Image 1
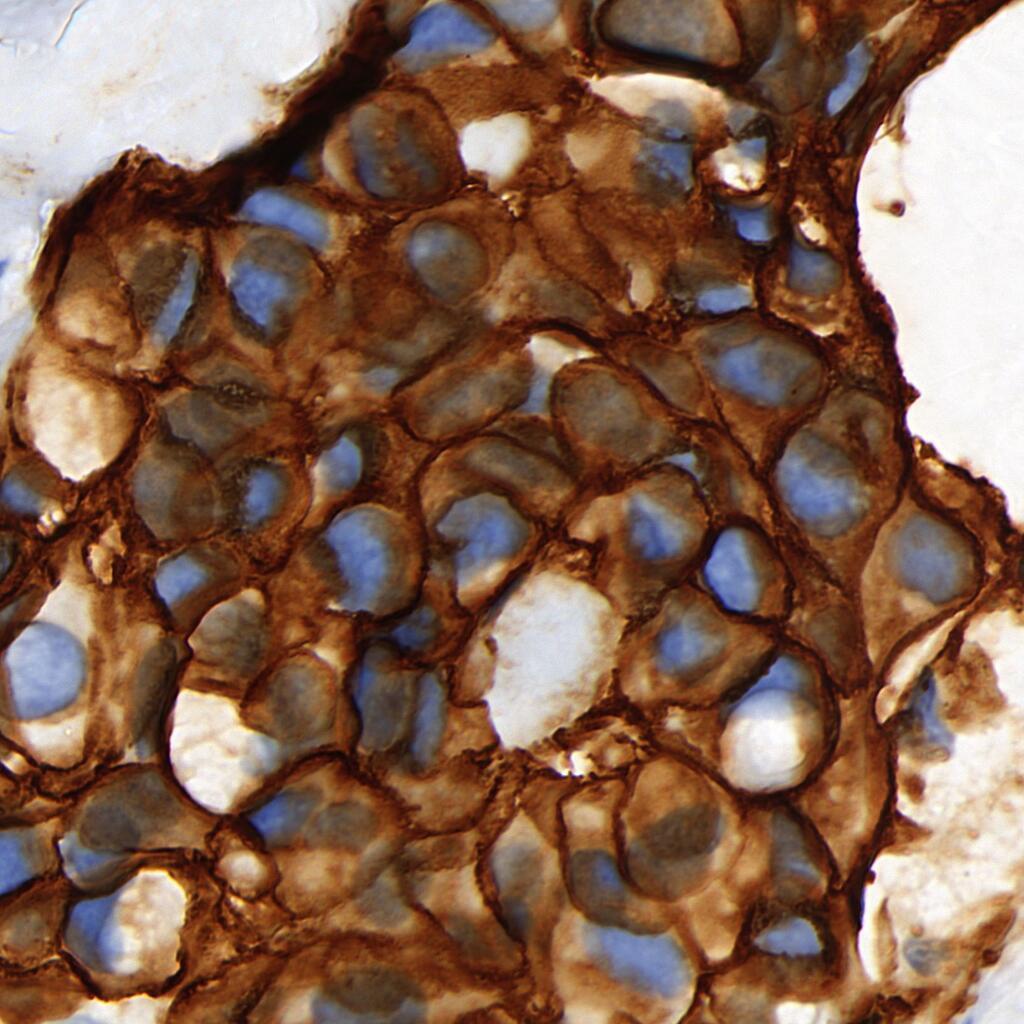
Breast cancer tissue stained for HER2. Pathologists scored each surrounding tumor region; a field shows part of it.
IHC score of the tumor region: 3+, positive.
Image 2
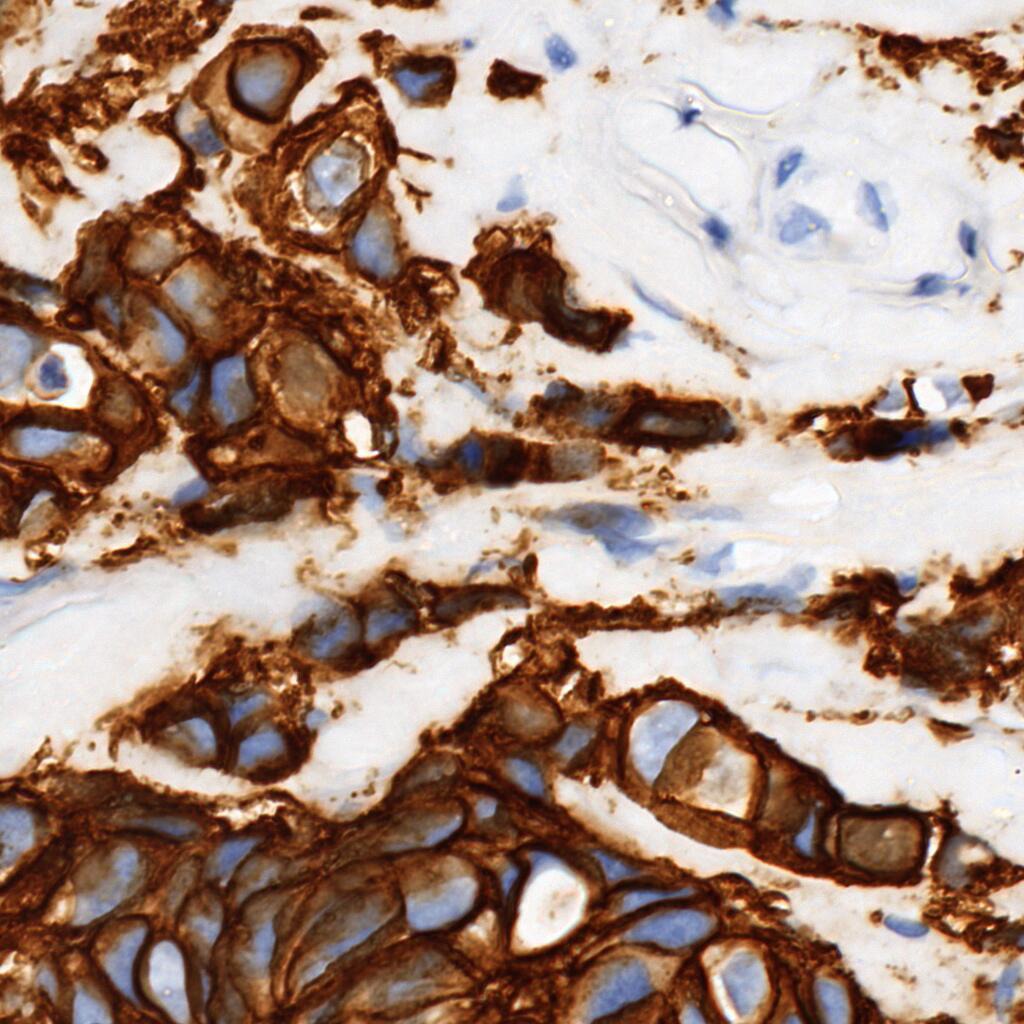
IHC score of the tumor region: 3+, positive.
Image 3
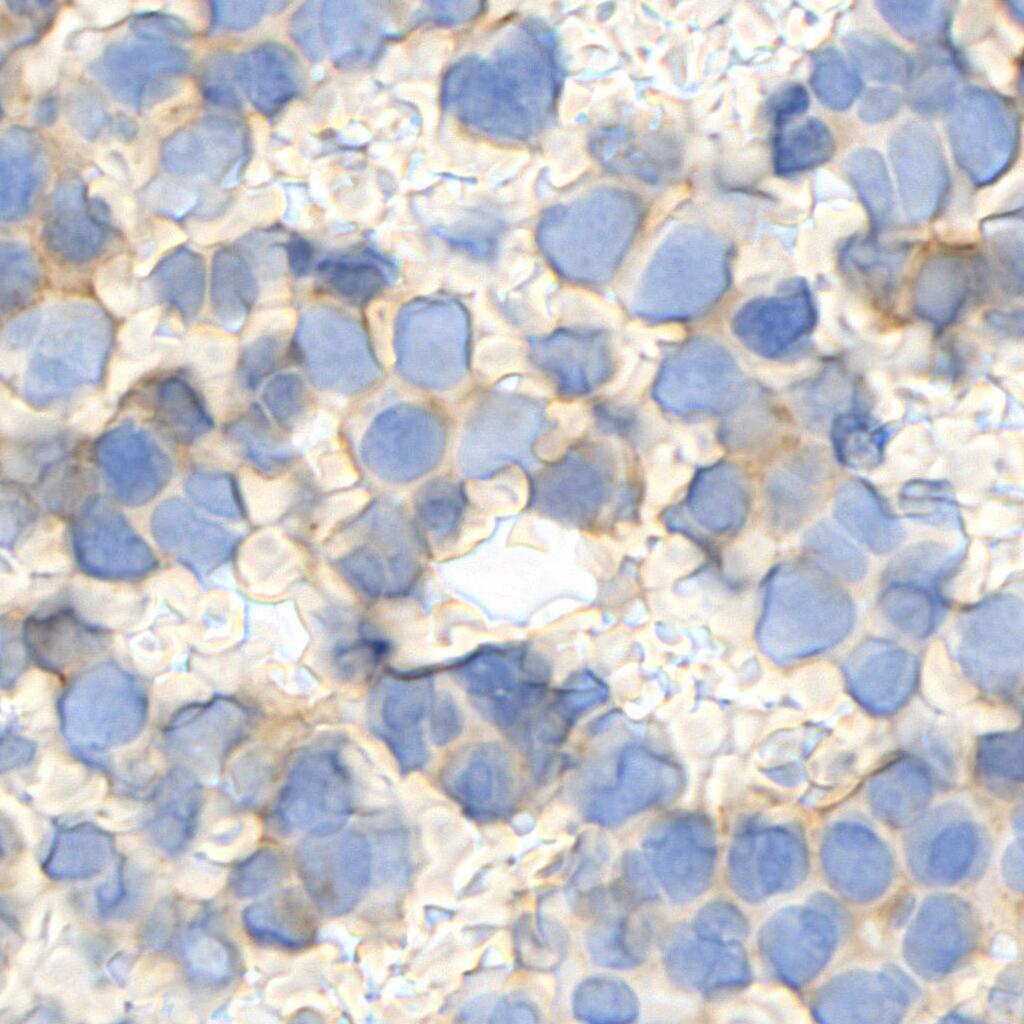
The region scores 1+, which is negative.
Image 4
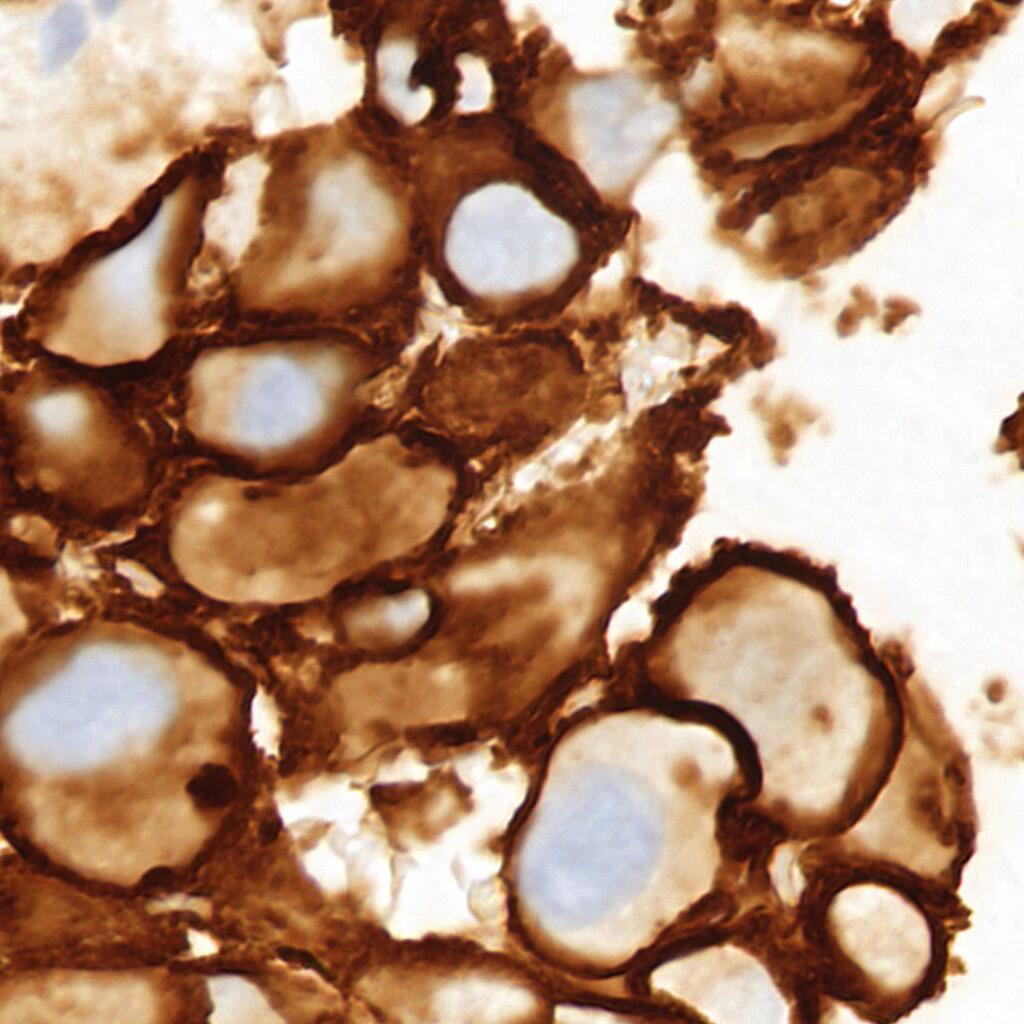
The region scores 3+, a score defined as intense, complete circumferential membrane staining in over 10% of tumor cells. The result is positive.